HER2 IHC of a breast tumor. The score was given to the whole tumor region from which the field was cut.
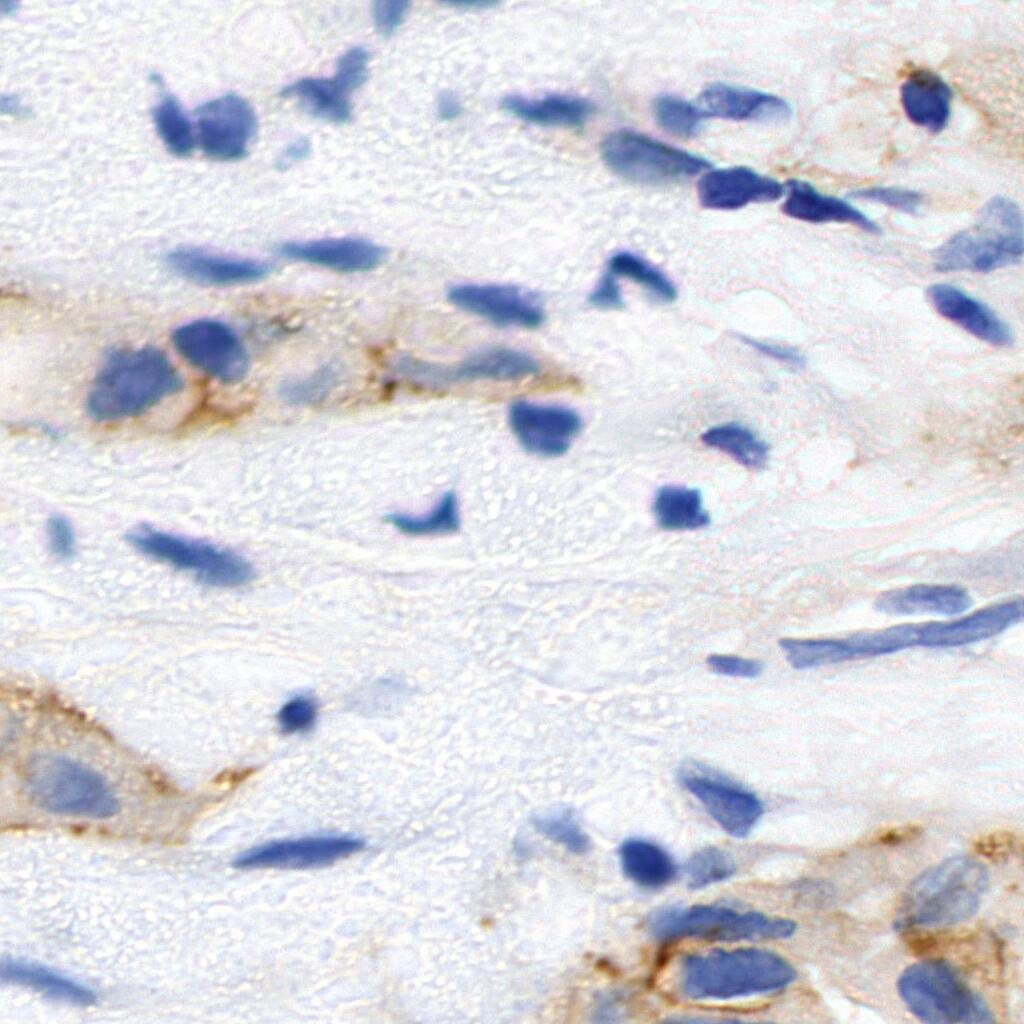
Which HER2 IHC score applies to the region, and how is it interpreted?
The region scores 2+, which is equivocal.